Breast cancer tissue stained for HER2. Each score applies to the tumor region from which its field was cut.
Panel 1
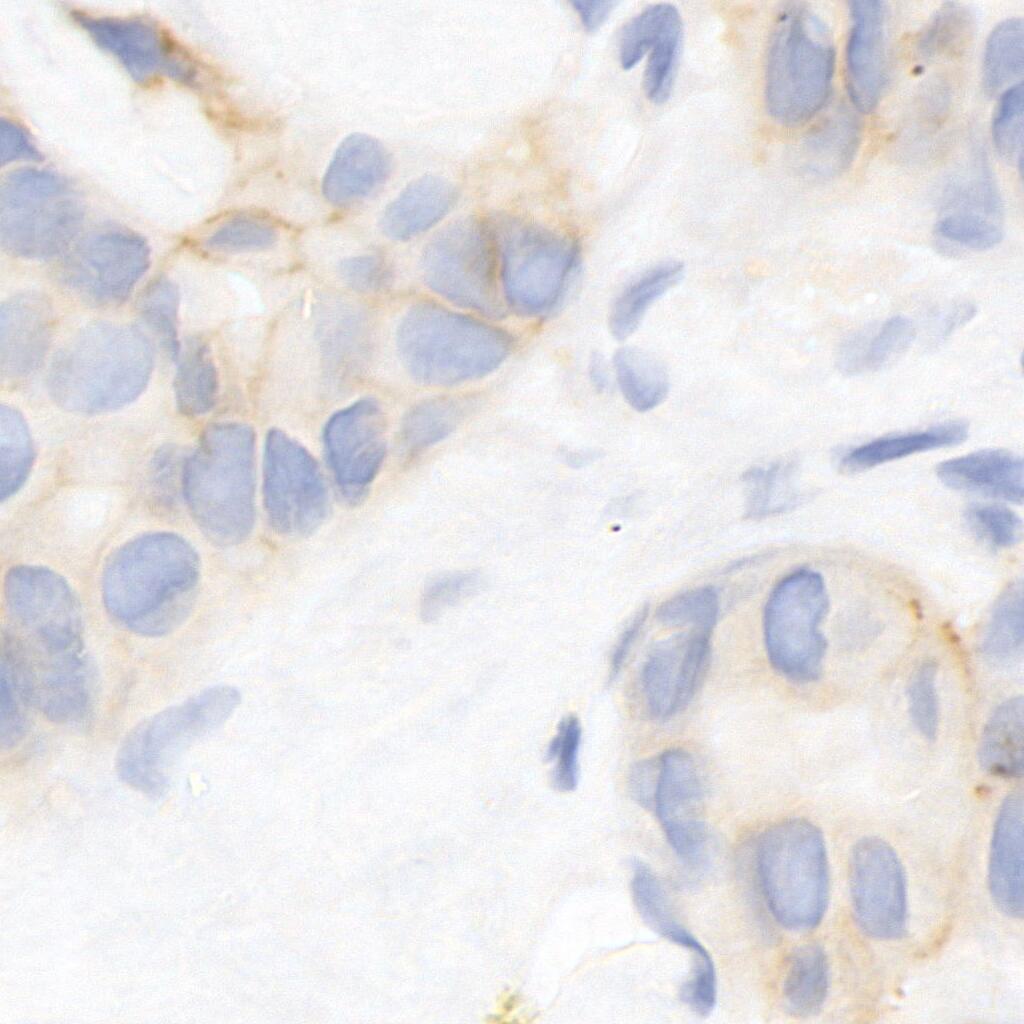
Region's HER2 IHC score: 1+
Interpretation: negative
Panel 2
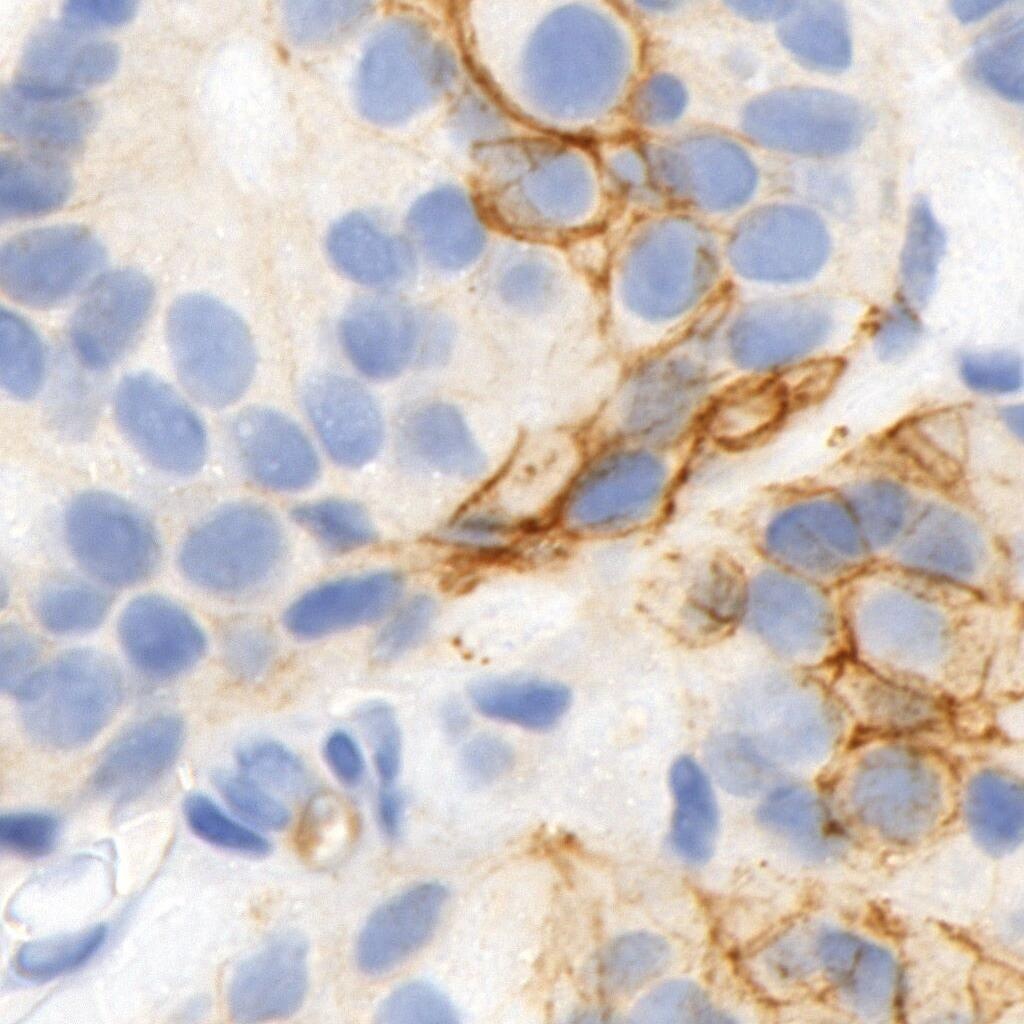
Region's HER2 IHC score: 2+
Interpretation: equivocal
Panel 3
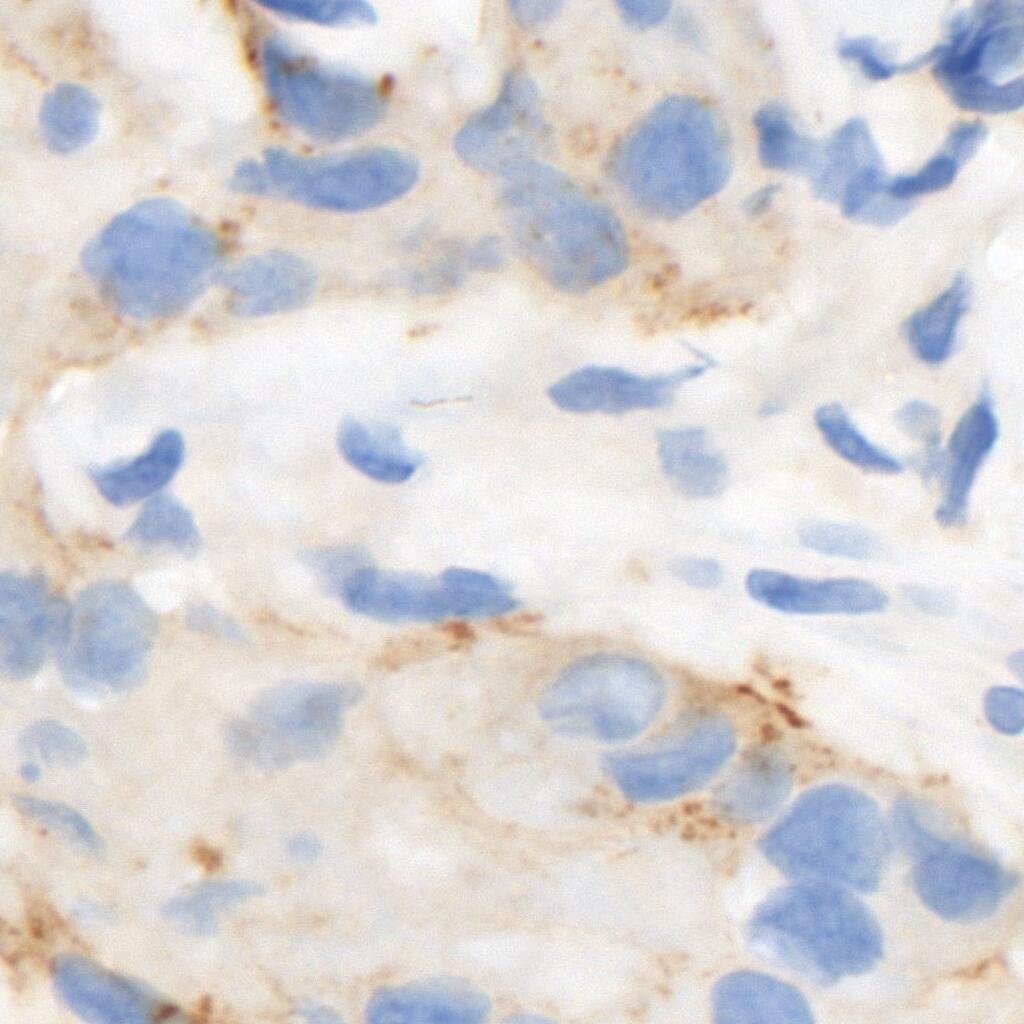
Region's HER2 IHC score: 0
Interpretation: negative